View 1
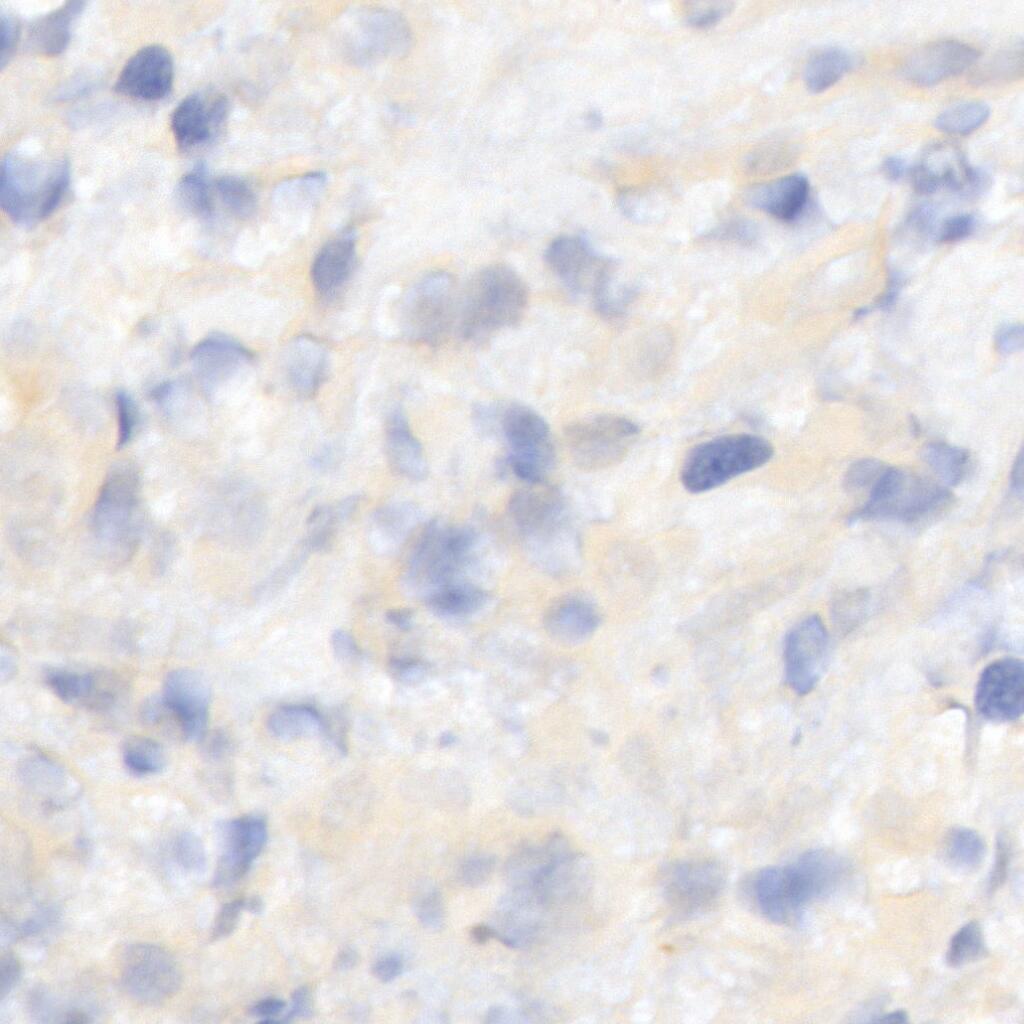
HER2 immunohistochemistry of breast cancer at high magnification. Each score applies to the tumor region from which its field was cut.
IHC score of the tumor region: 0
Interpretation: negative
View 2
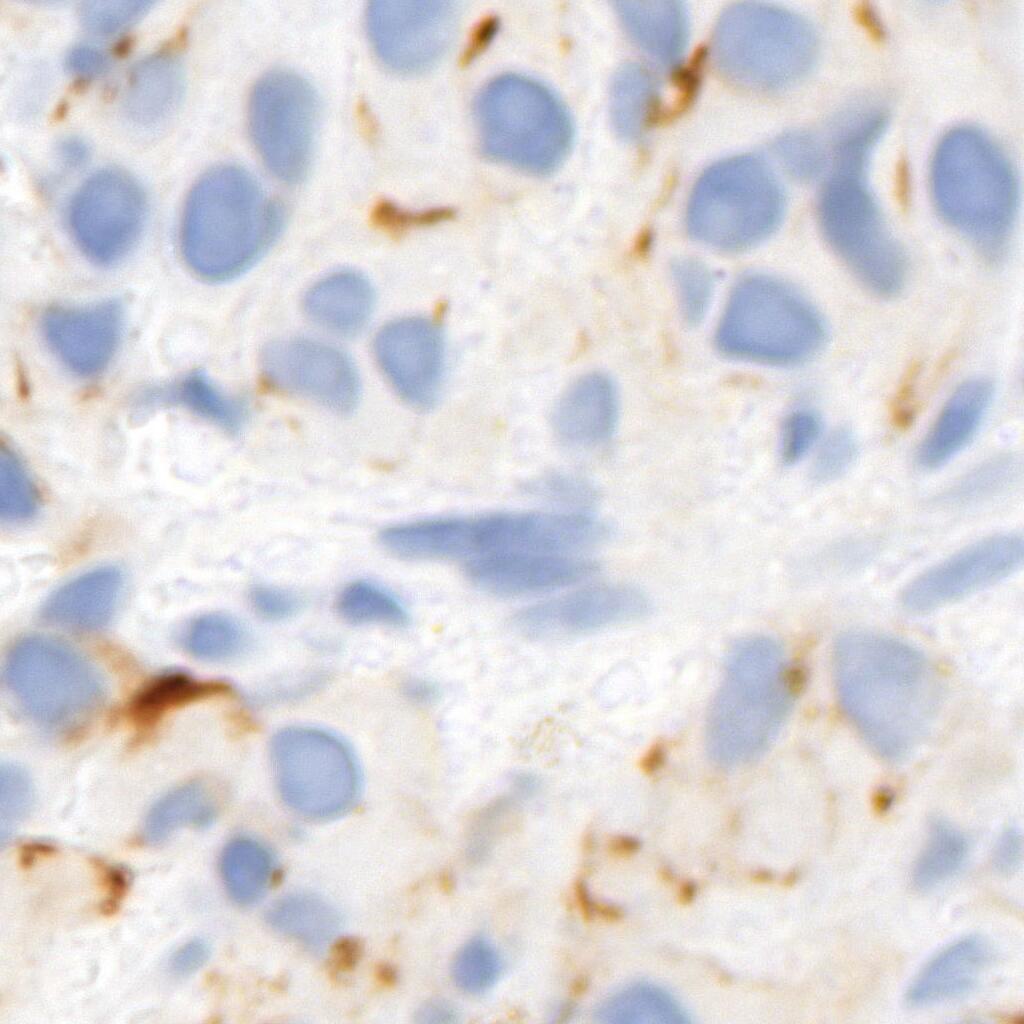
Region's HER2 IHC score: 1+
Interpretation: negative